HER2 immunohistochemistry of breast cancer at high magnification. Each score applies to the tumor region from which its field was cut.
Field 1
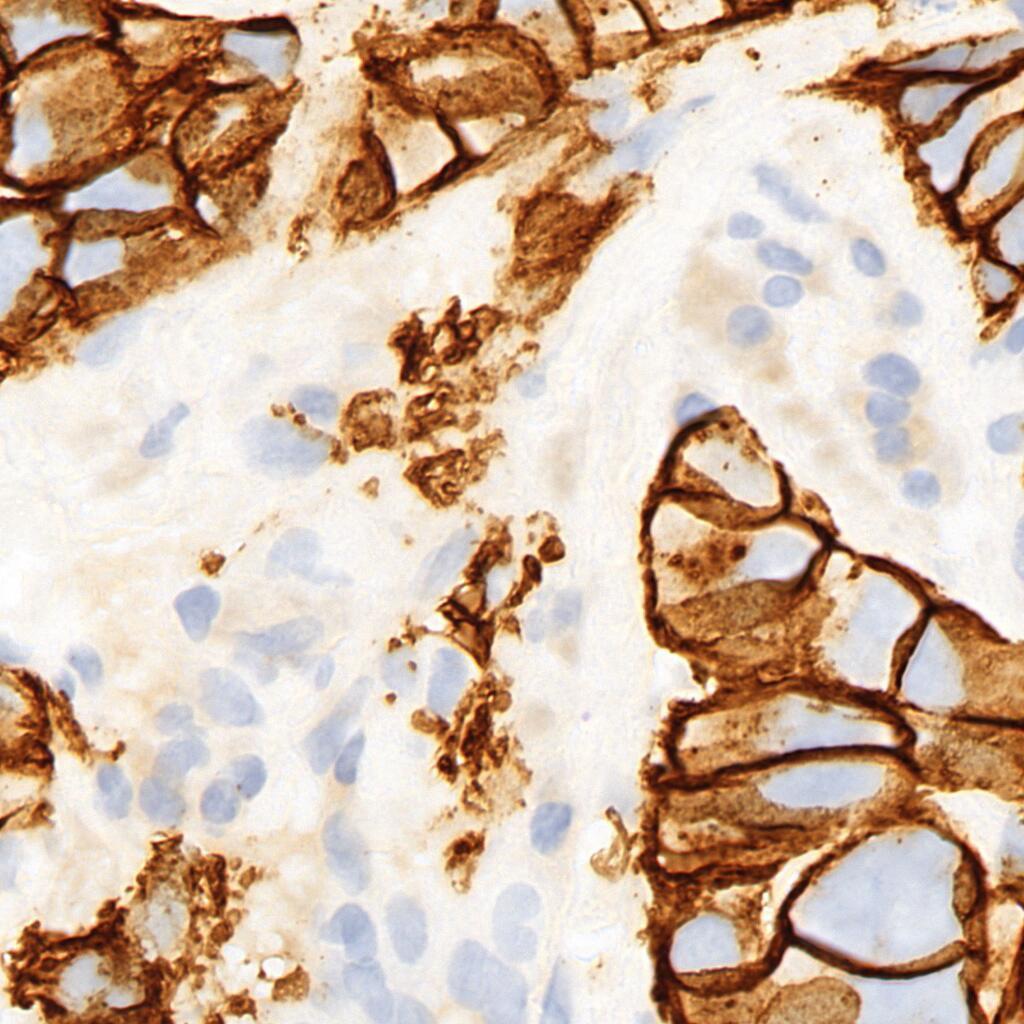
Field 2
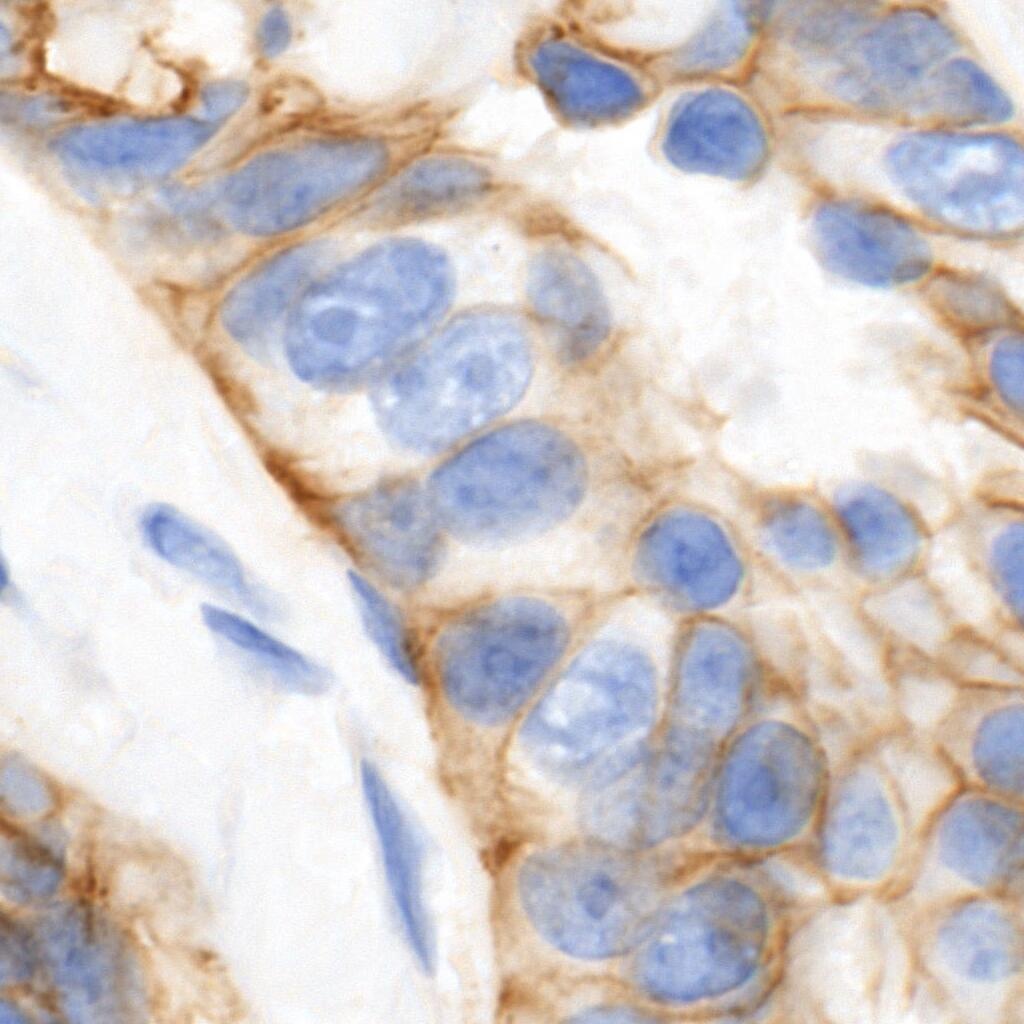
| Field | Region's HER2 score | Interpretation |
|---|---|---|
| 1 | 3+ | positive |
| 2 | 2+ | equivocal |